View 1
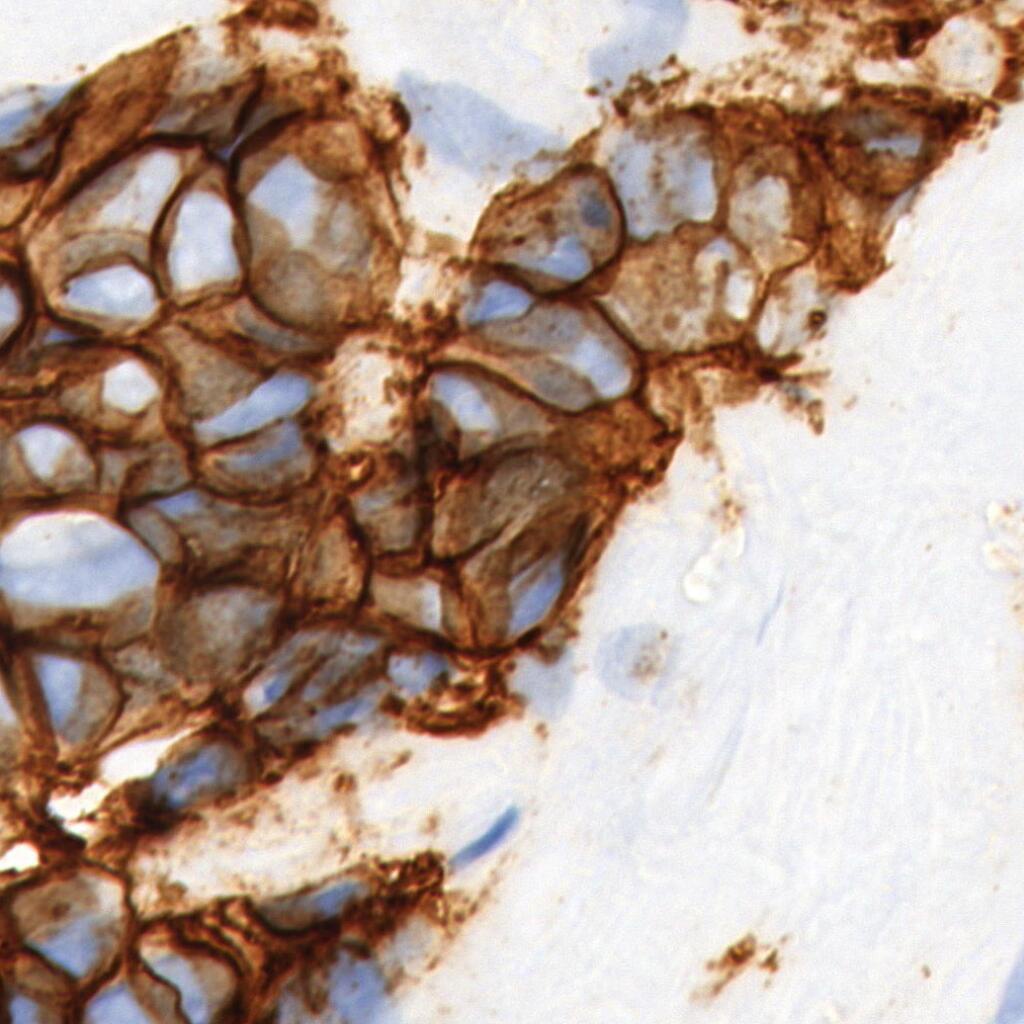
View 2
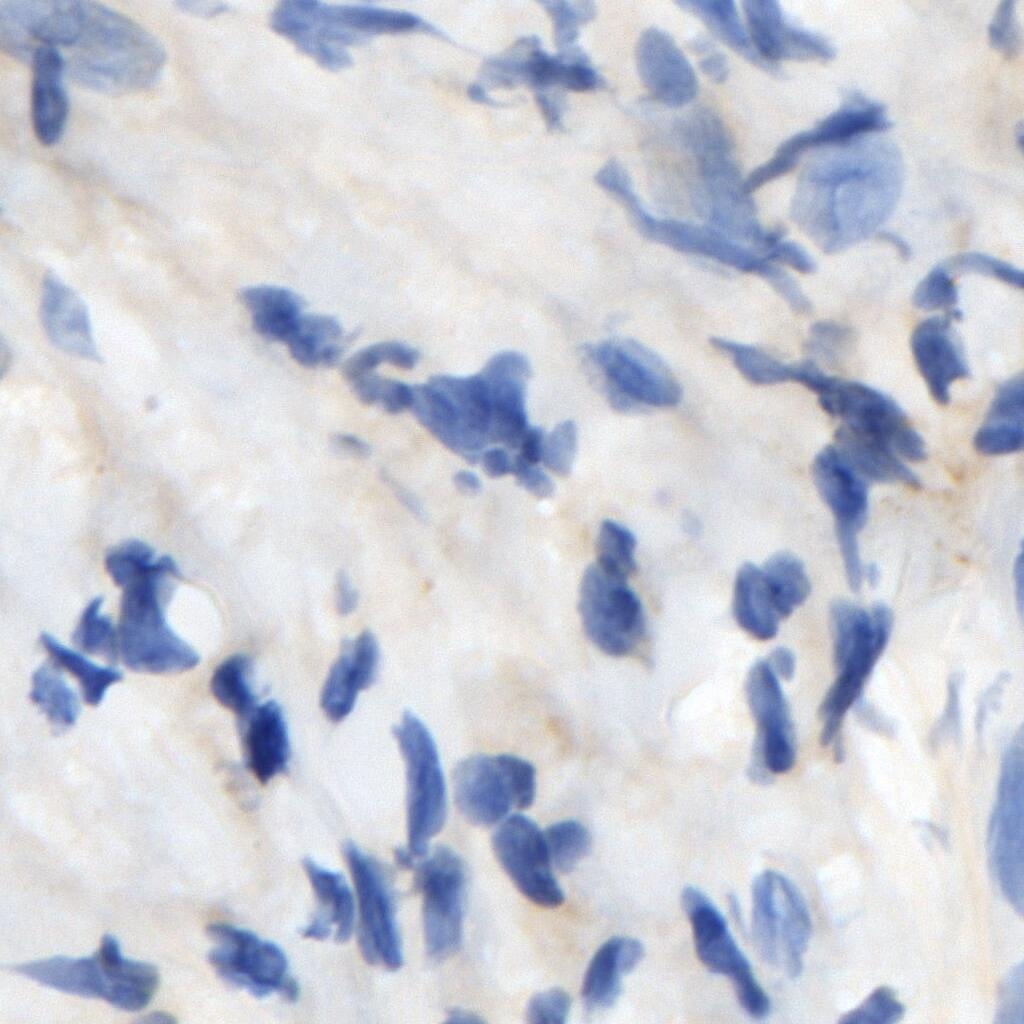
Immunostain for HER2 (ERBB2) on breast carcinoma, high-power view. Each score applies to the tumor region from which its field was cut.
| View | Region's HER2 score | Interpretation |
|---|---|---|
| 1 | 3+ | positive |
| 2 | 0 | negative |